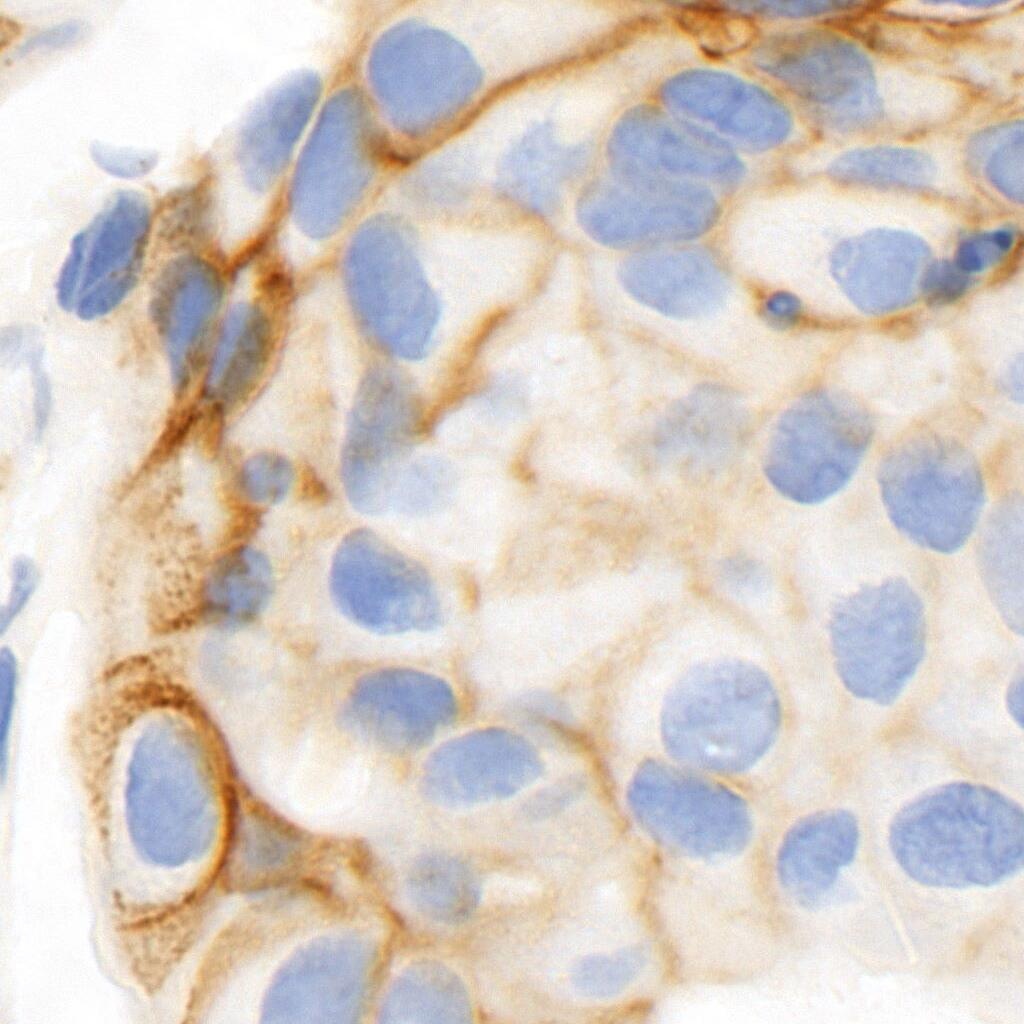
HER2 IHC of a breast tumor.
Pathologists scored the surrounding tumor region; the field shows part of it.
HER2 score of the region: 2+
Interpretation: equivocal. In situ hybridization is needed.